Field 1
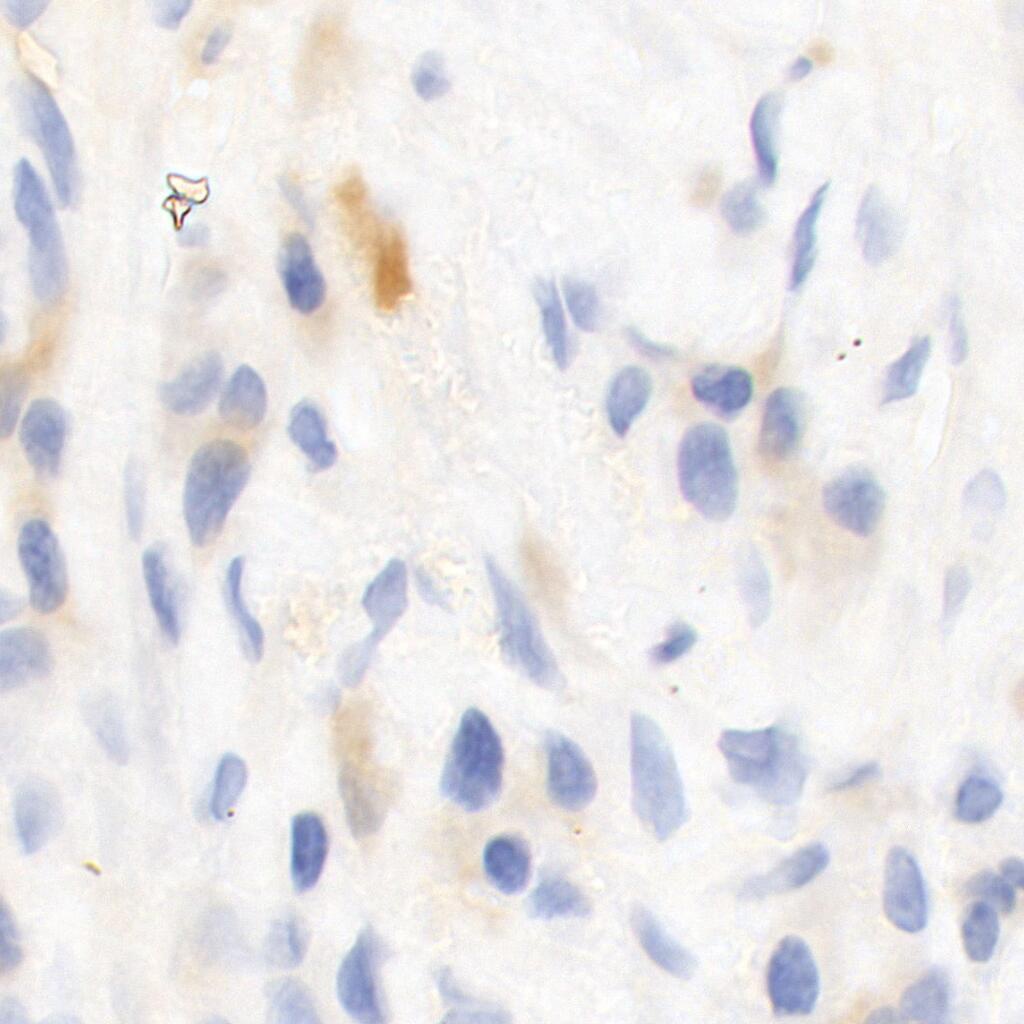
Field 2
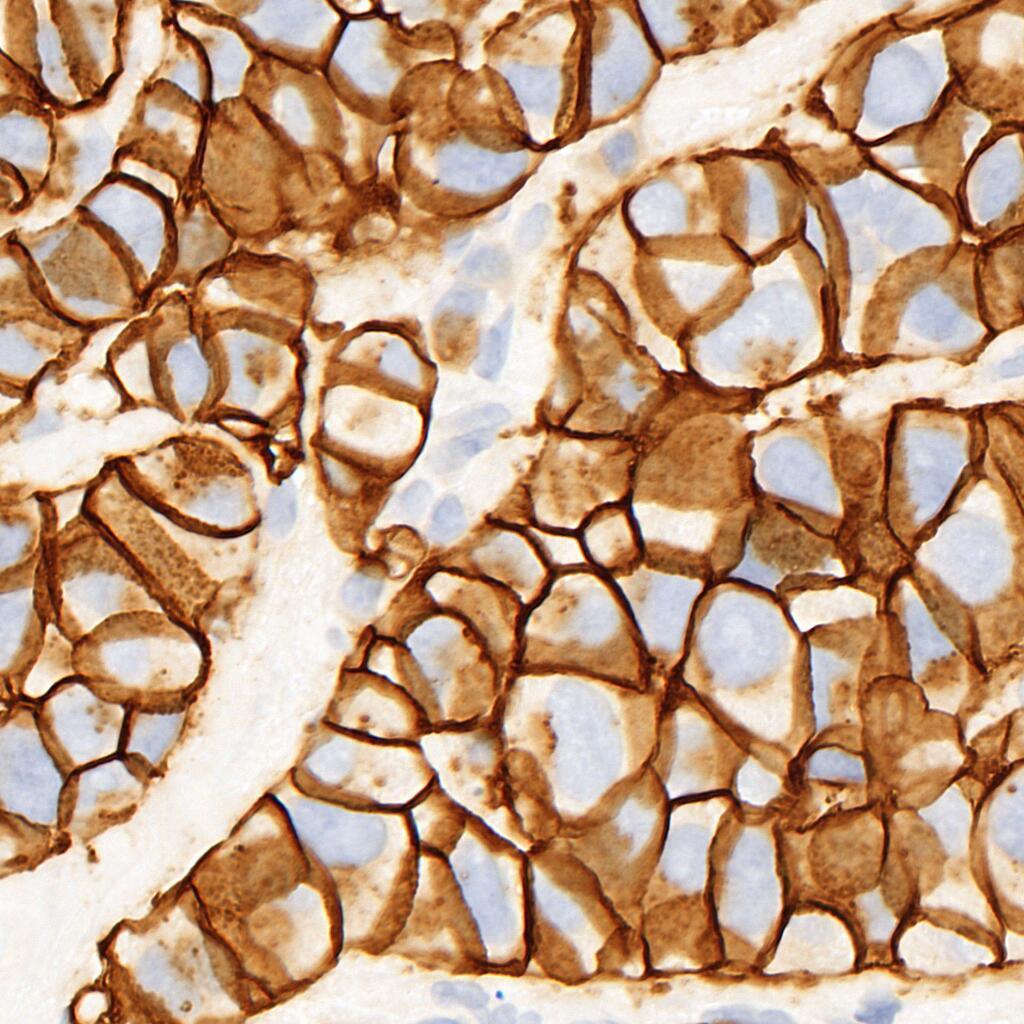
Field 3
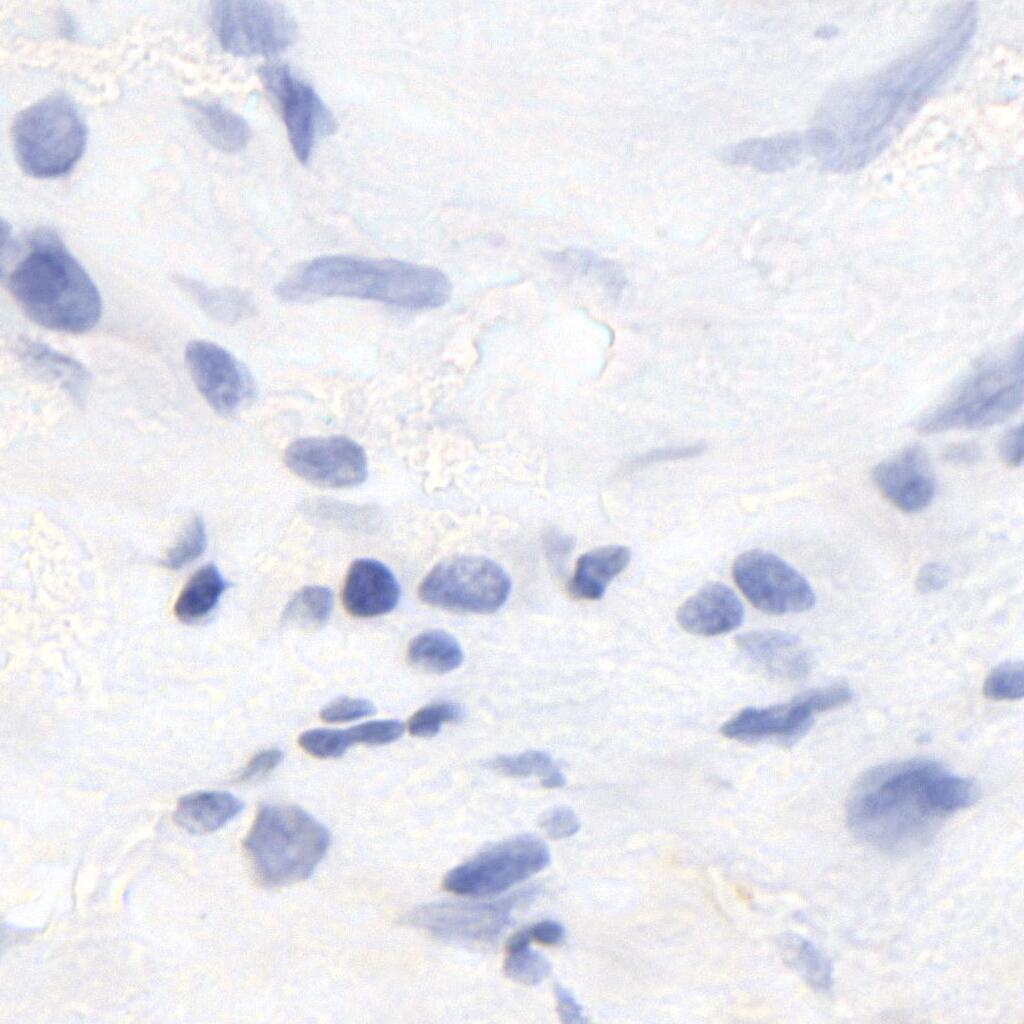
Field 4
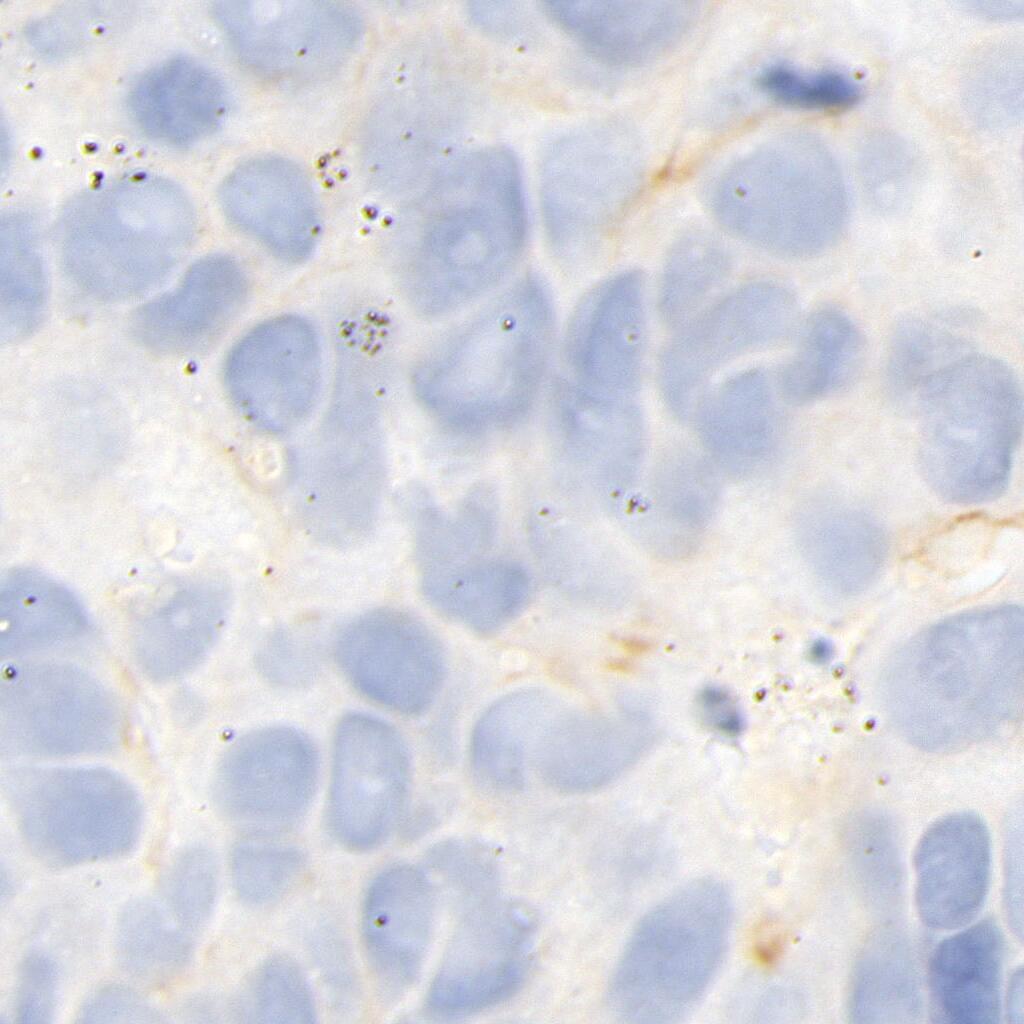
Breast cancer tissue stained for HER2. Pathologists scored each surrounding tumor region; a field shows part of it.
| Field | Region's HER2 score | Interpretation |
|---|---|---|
| 1 | 0 | negative |
| 2 | 3+ | positive |
| 3 | 0 | negative |
| 4 | 0 | negative |